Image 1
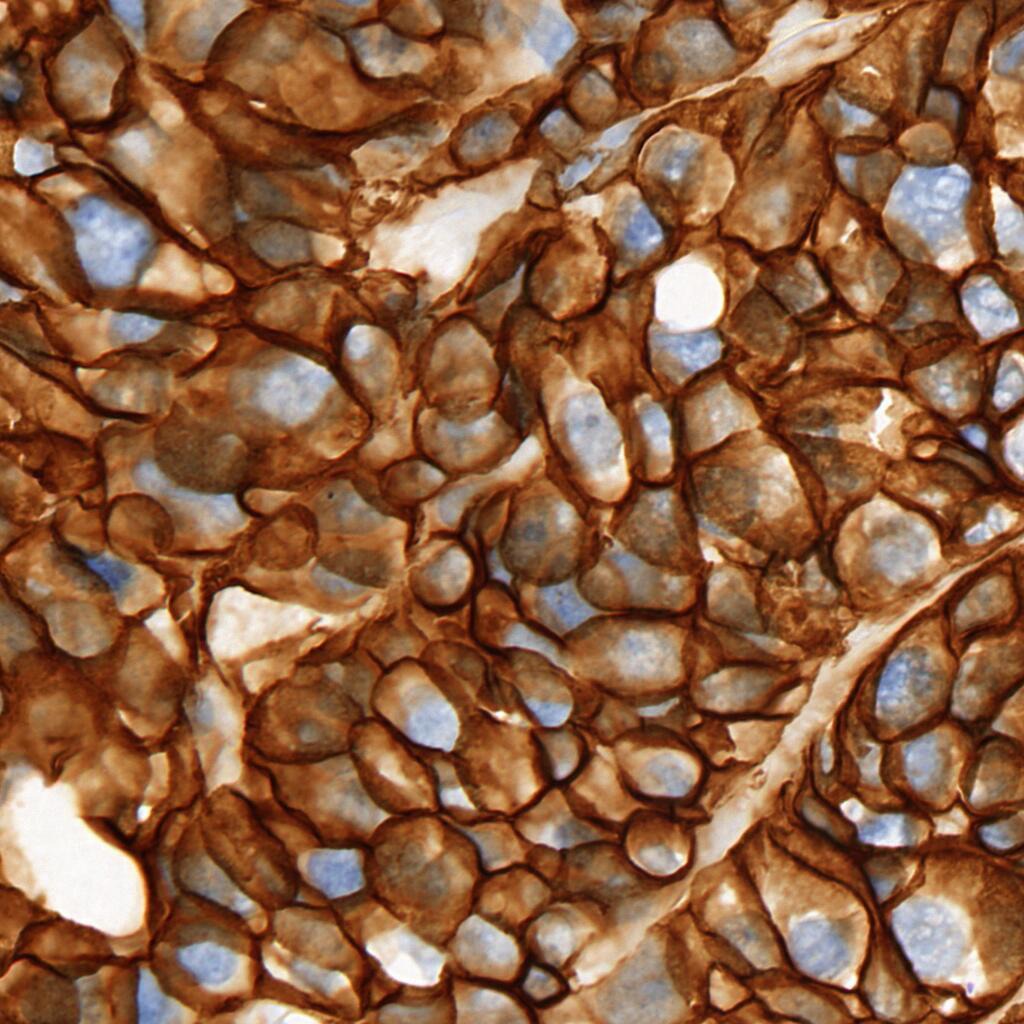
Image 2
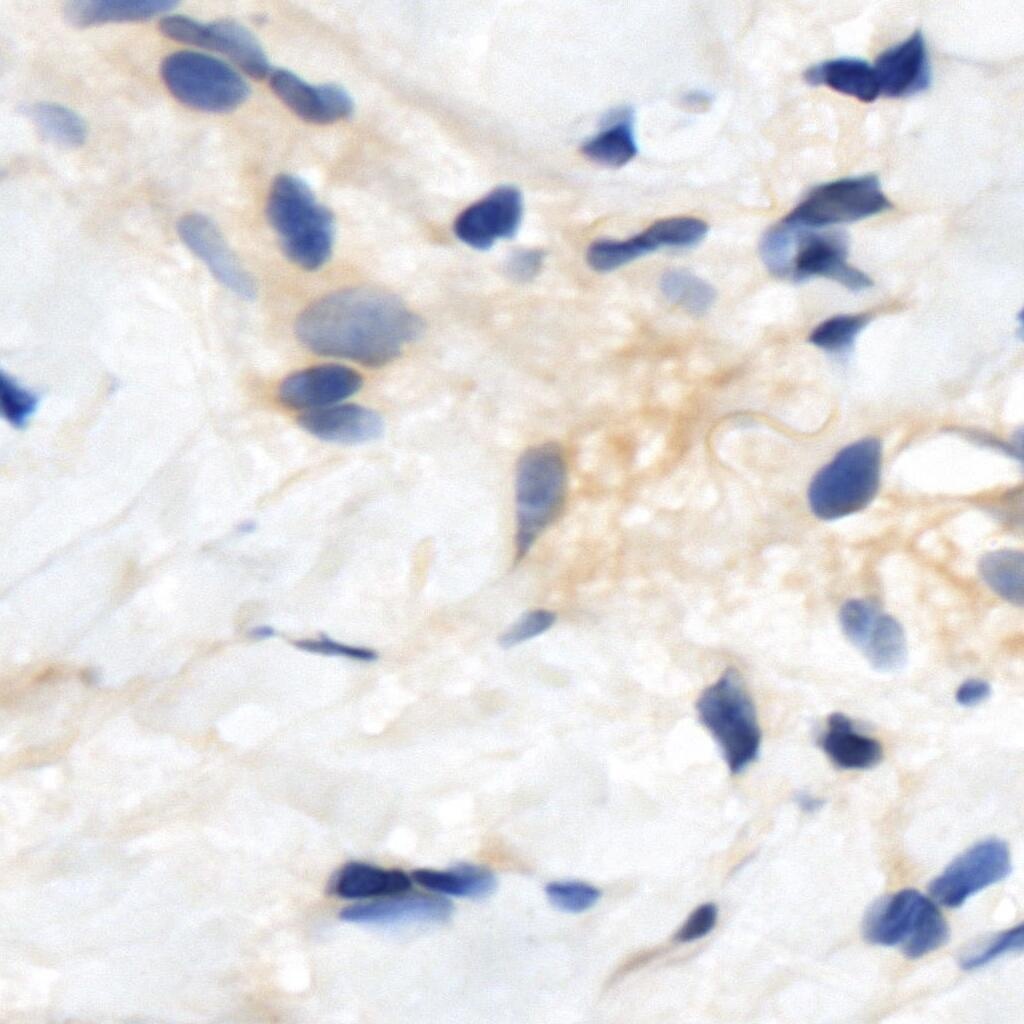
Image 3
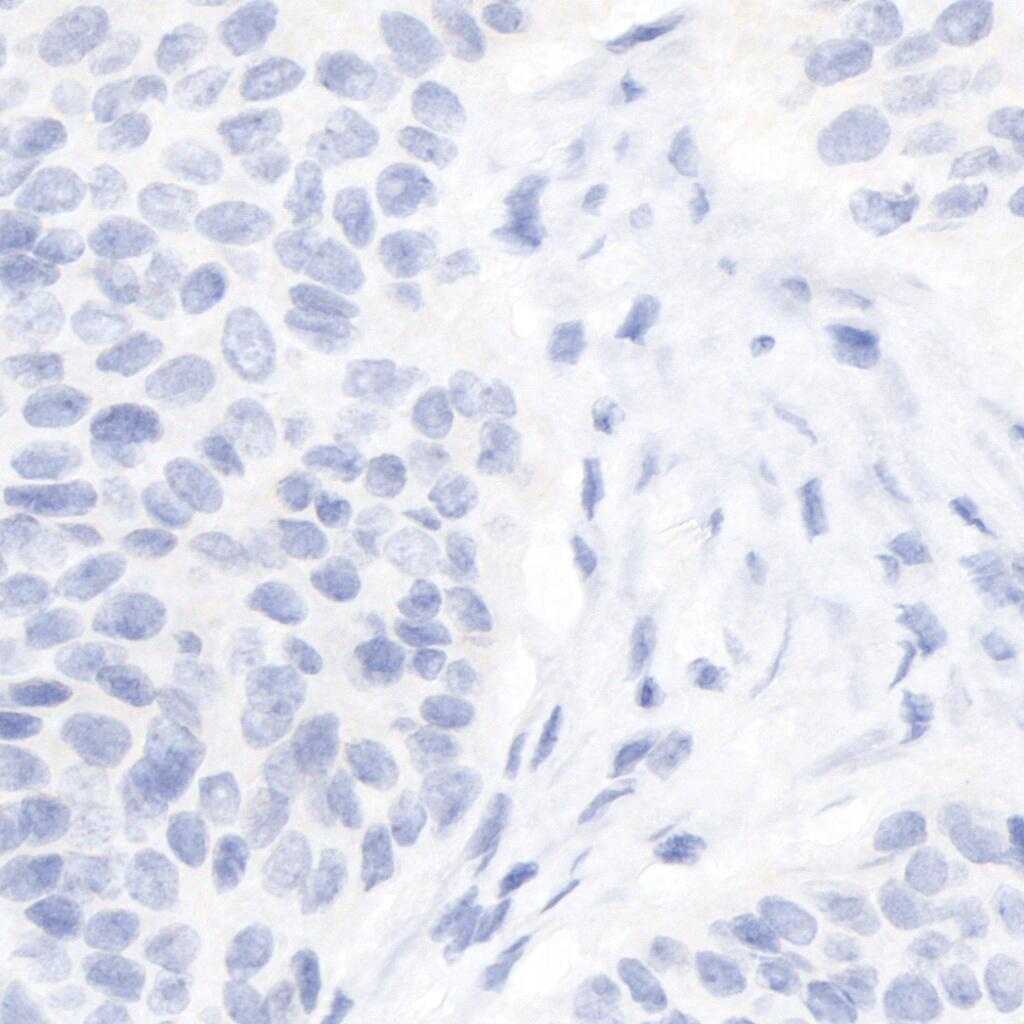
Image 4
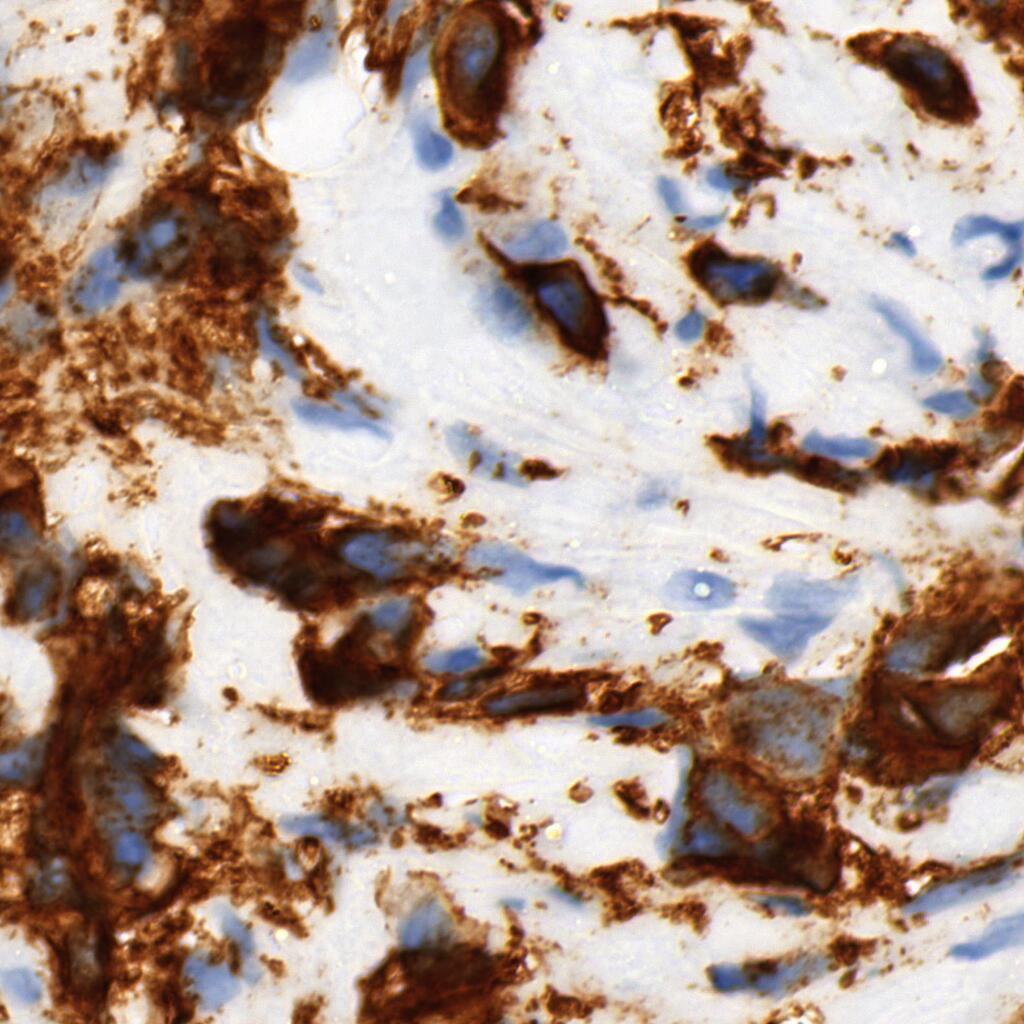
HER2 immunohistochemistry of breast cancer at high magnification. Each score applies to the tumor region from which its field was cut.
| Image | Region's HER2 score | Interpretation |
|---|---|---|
| 1 | 3+ | positive |
| 2 | 0 | negative |
| 3 | 0 | negative |
| 4 | 3+ | positive |